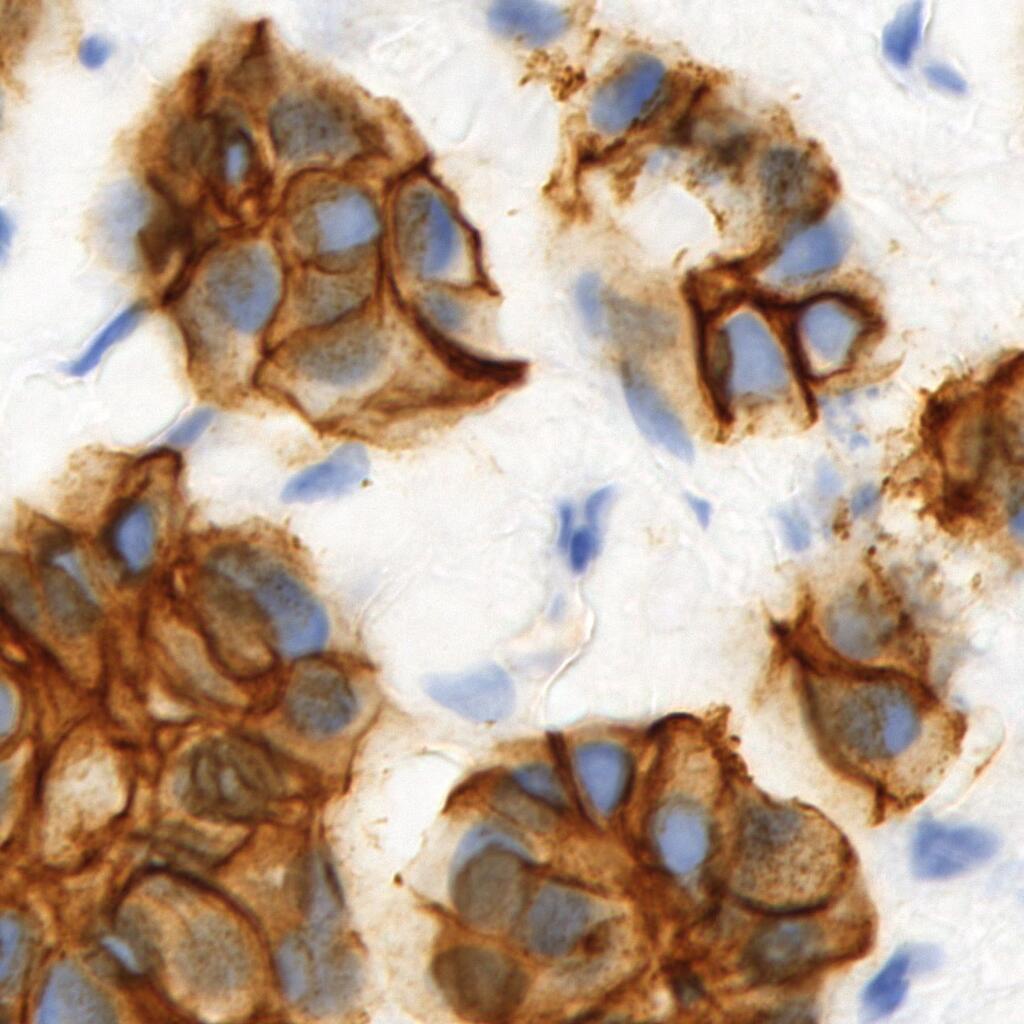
HER2 IHC of a breast tumor.
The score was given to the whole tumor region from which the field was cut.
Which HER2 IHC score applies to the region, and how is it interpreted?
The region is positive for HER2 by immunohistochemistry (score 3+). One field does not decide a patient's score, which is read over all tumor cells in the specimen.